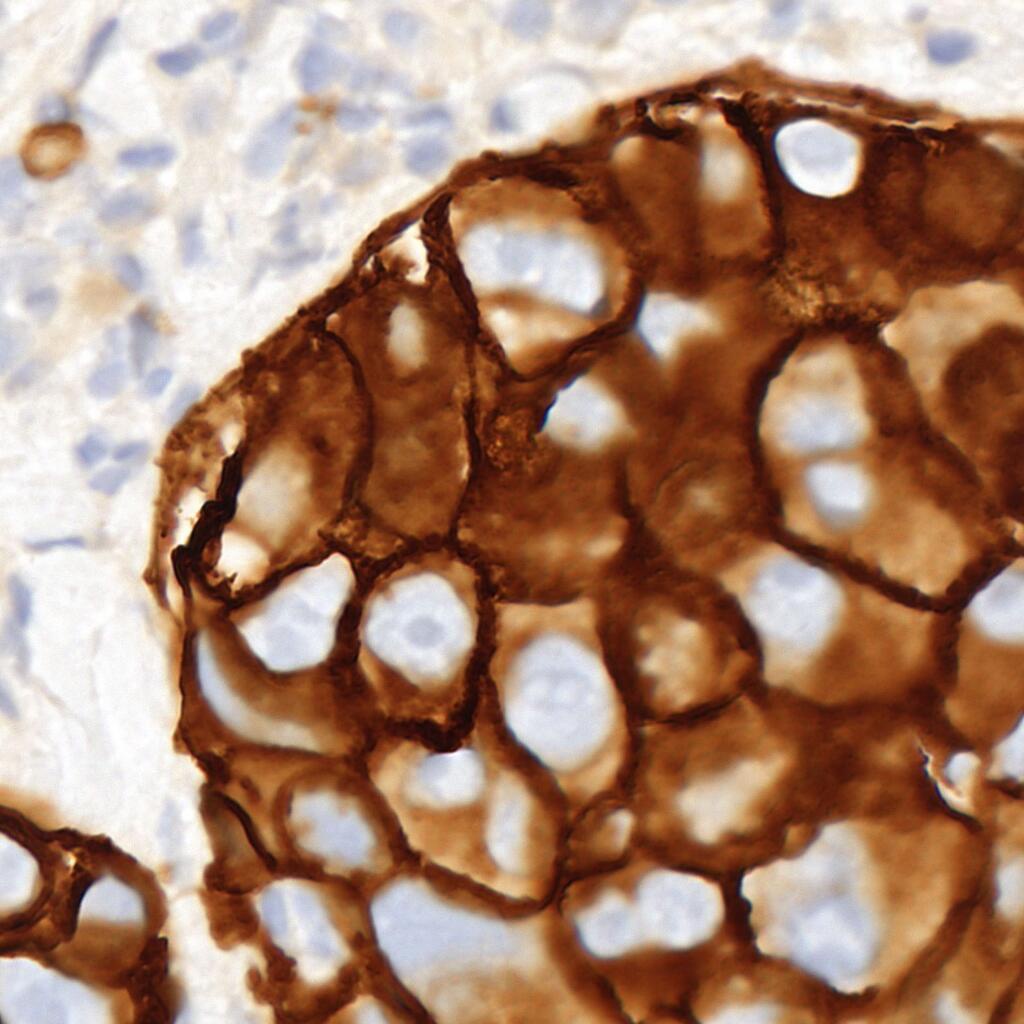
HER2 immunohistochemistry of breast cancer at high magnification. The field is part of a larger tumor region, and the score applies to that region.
IHC score of the tumor region: 3+
Interpretation: positive